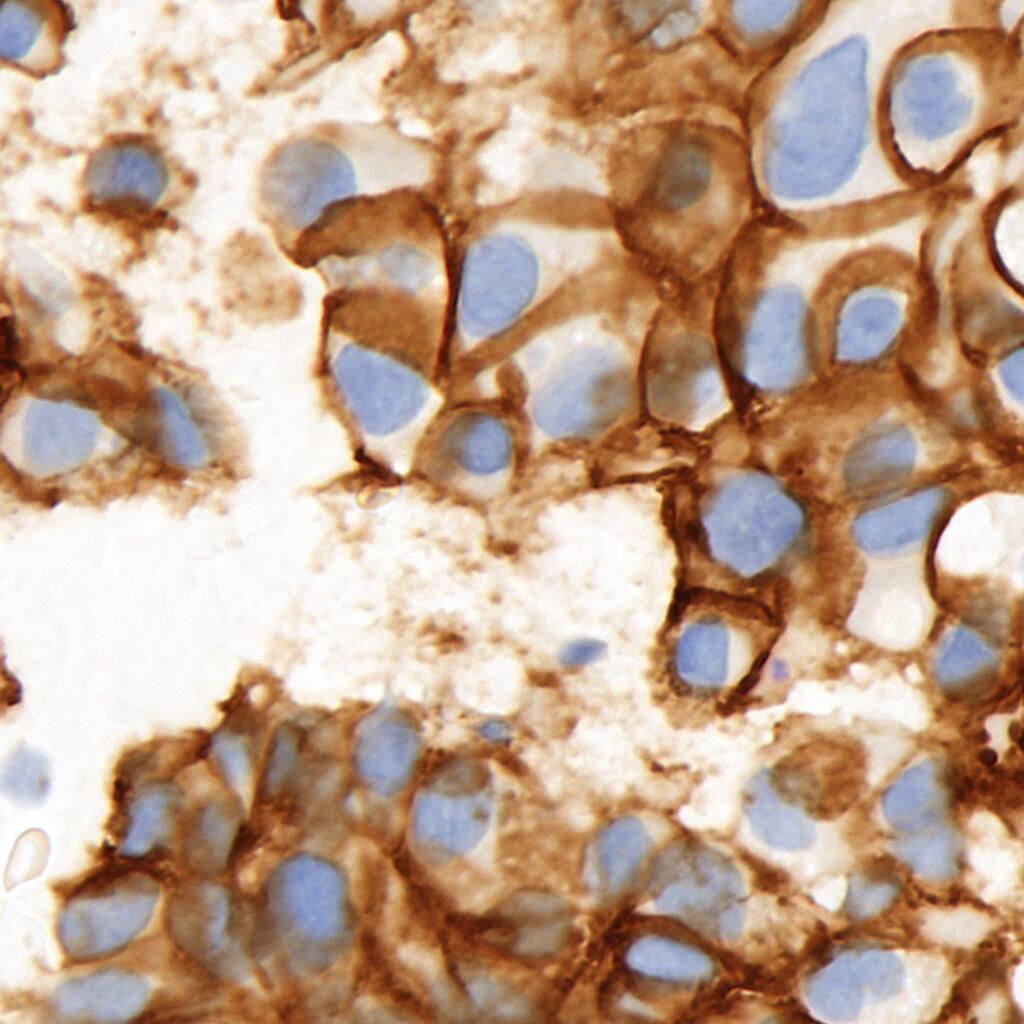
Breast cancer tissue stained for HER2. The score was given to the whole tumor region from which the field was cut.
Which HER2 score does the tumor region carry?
The region scores 3+, a score defined as intense, complete circumferential membrane staining in over 10% of tumor cells. The result is positive.